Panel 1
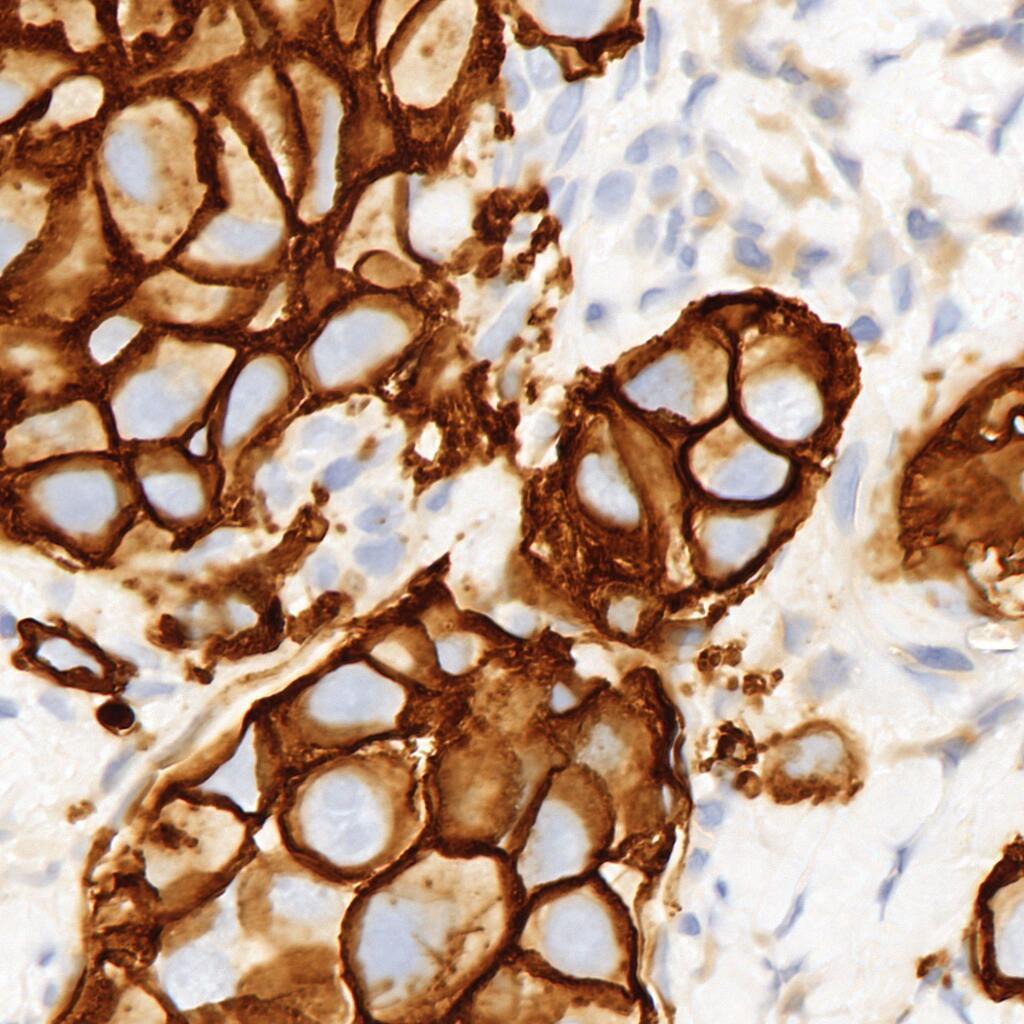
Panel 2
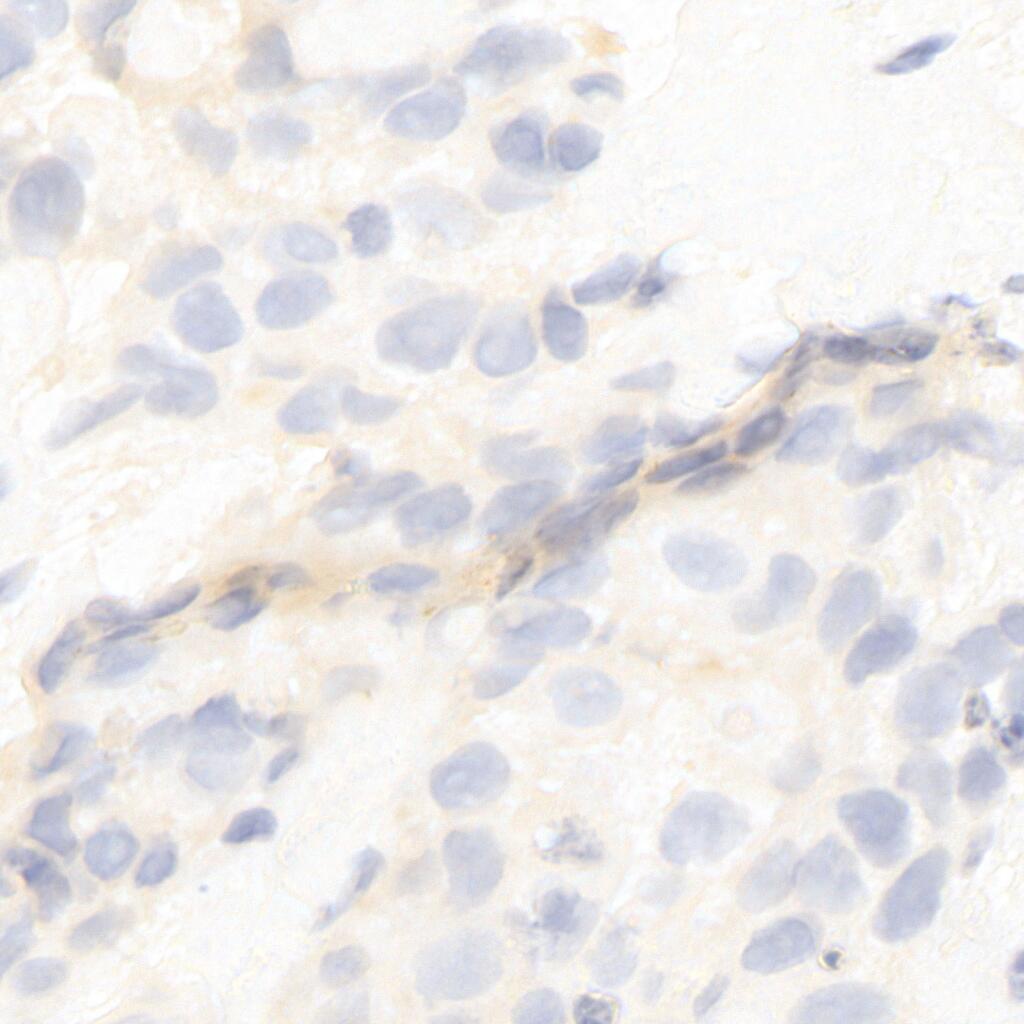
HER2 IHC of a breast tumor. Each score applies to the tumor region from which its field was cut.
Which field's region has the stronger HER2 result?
The region of Panel 1 (3+) scores higher than the region of Panel 2 (0).
Panel 1: positive.
Panel 2: negative.